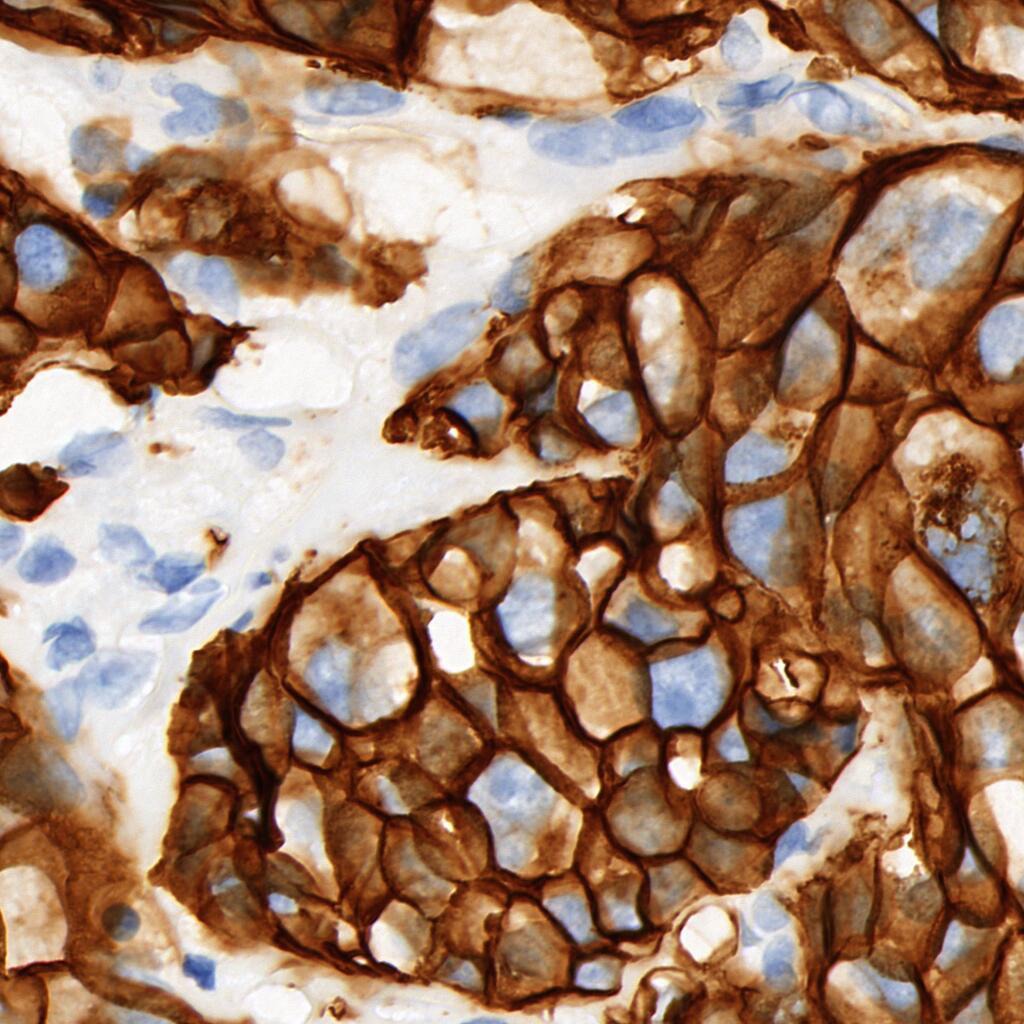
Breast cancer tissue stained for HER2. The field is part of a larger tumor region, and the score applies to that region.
IHC score of the tumor region: 3+
Interpretation: positive